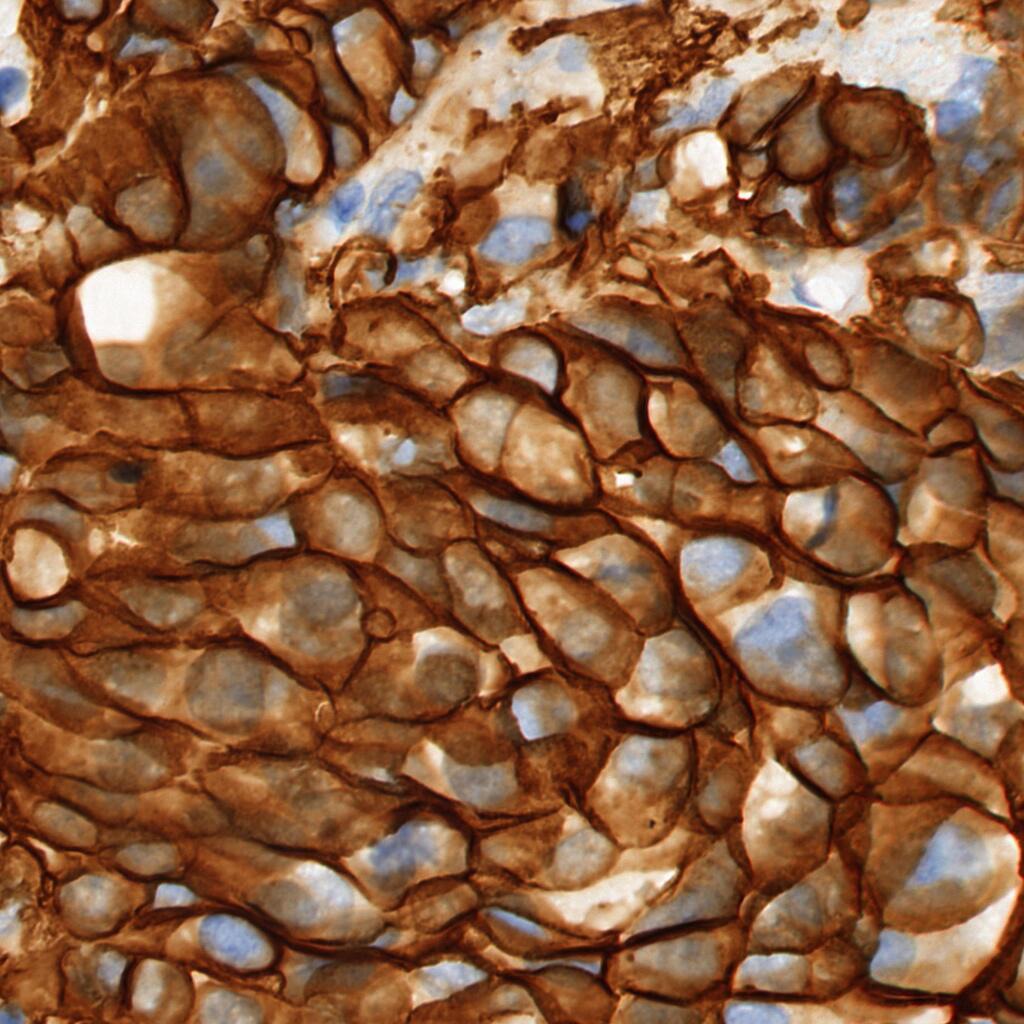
Breast cancer tissue stained for HER2.
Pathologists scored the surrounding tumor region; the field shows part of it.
HER2 score of the region: 3+
Interpretation: positive